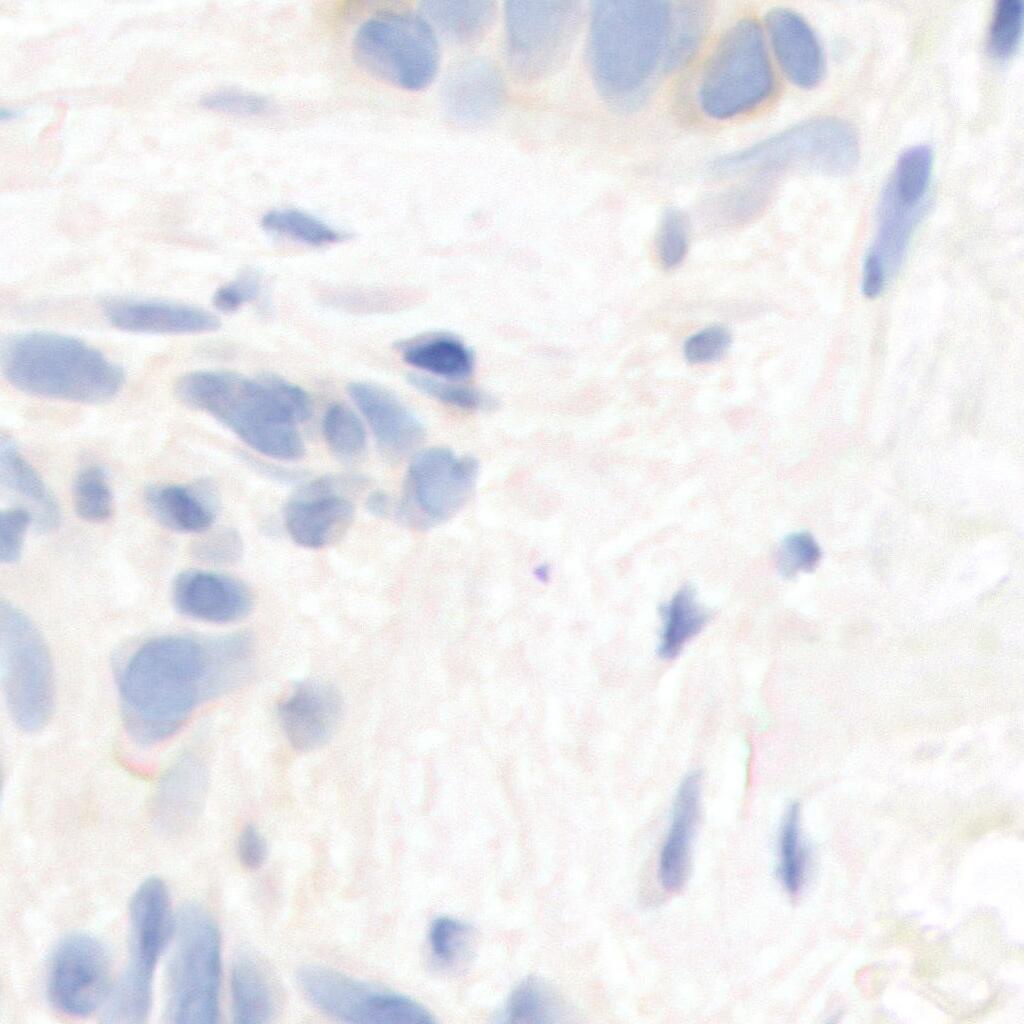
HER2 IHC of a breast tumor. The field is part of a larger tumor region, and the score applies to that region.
HER2 score of the region: 0
Interpretation: negative